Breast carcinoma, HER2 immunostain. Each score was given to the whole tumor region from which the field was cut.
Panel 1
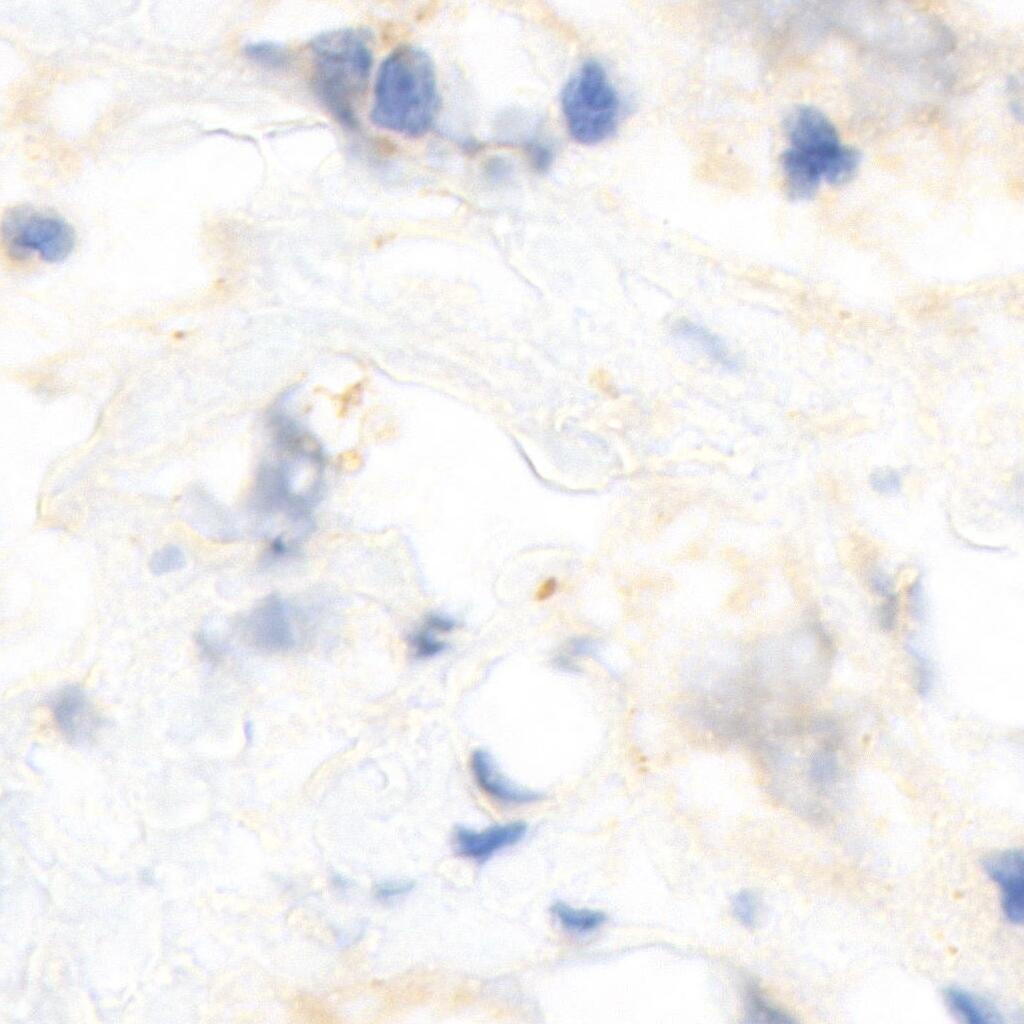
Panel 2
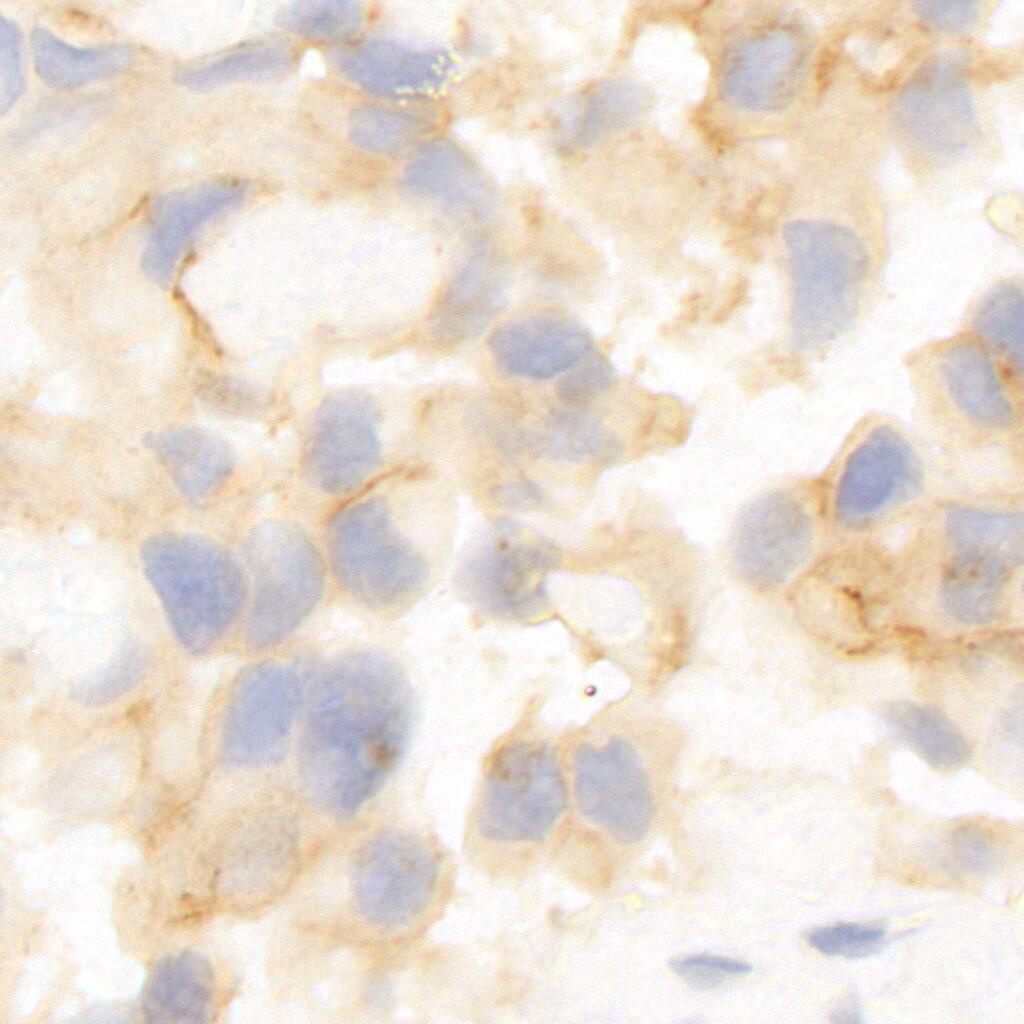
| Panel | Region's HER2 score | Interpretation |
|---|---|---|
| 1 | 0 | negative |
| 2 | 1+ | negative |